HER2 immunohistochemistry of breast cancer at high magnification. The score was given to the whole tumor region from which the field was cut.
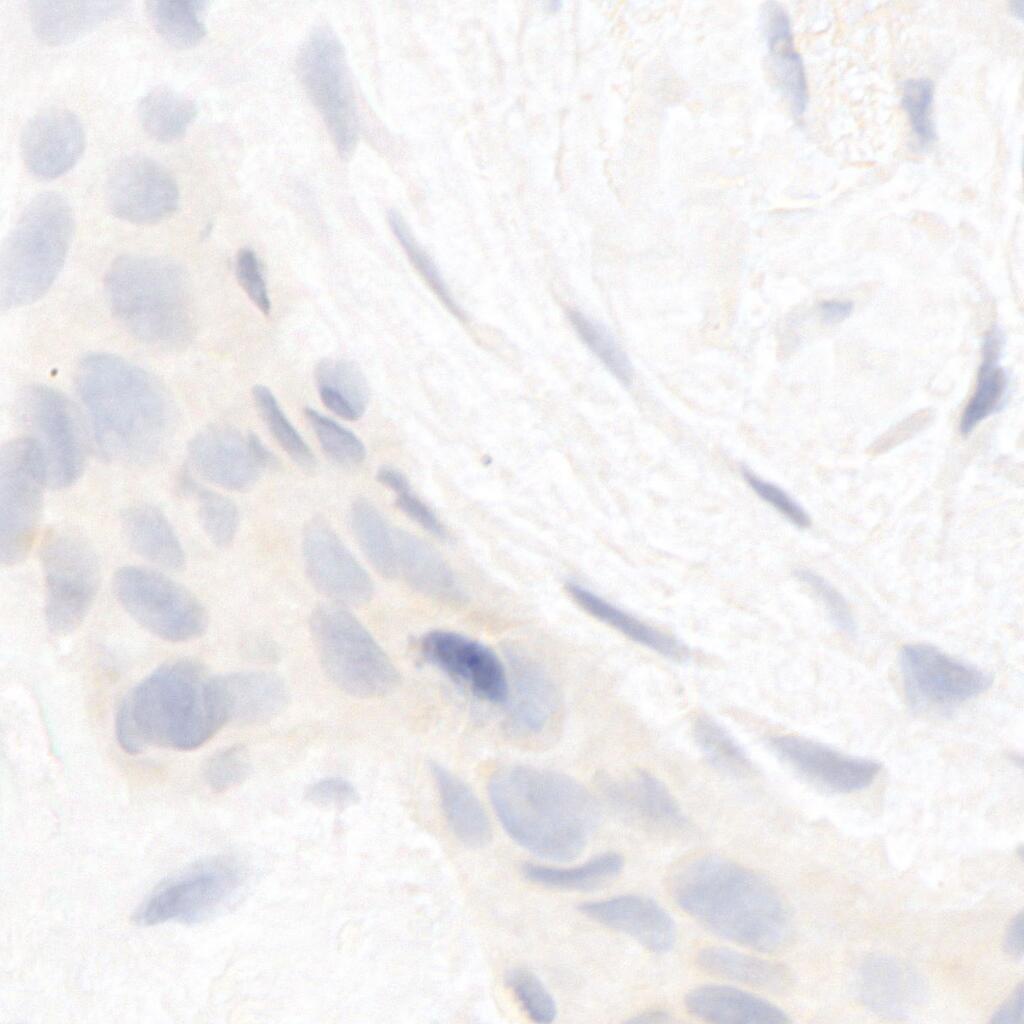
HER2 score of the region: 0
Interpretation: negative